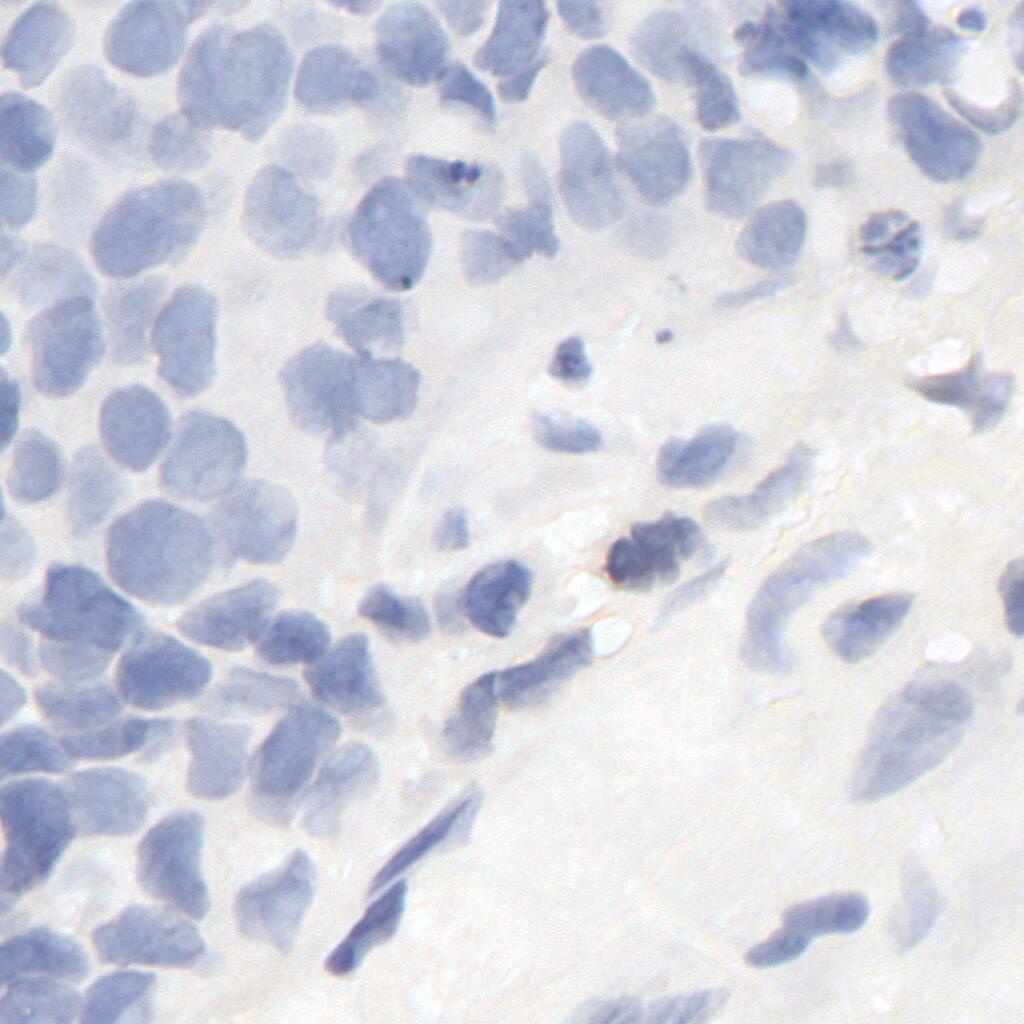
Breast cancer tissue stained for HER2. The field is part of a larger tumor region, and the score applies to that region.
{"region_her2_score": "0", "interpretation": "negative"}